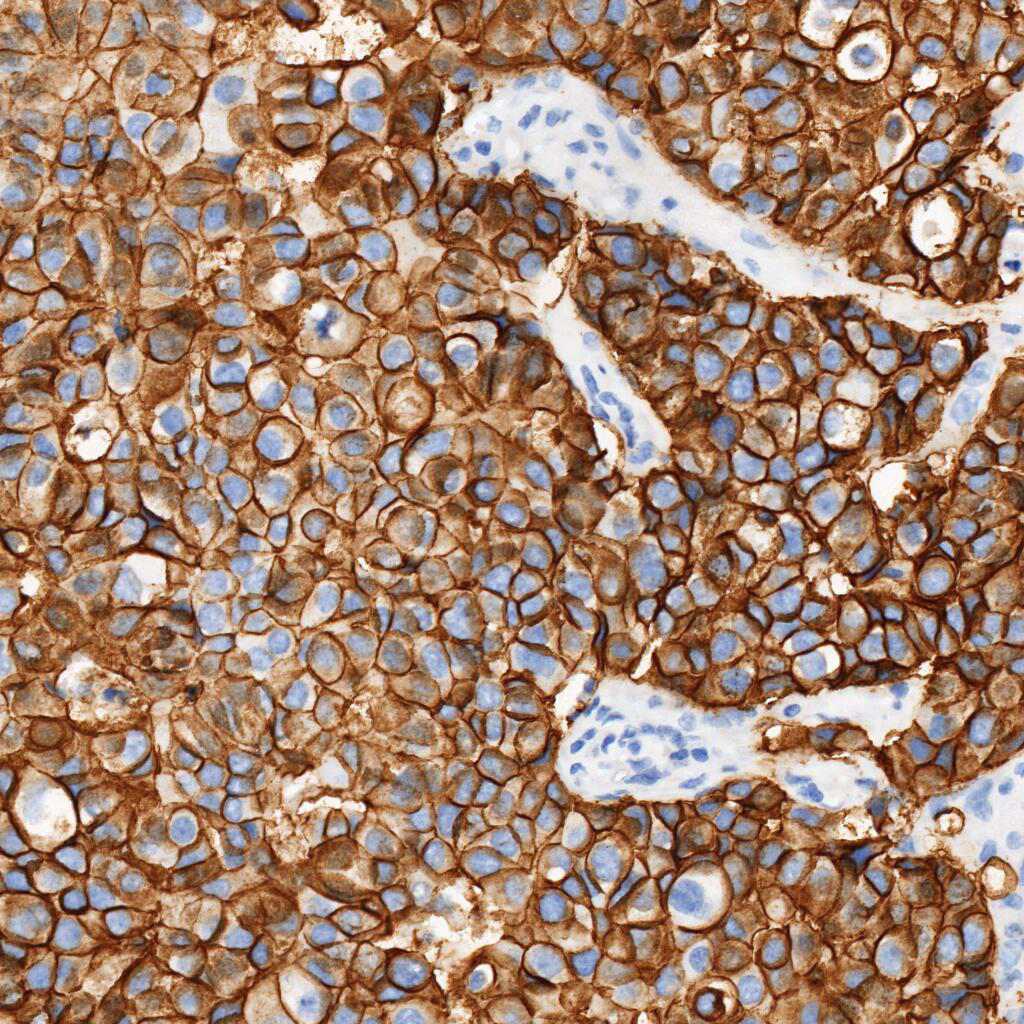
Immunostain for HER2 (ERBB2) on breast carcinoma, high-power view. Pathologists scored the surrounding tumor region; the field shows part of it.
The region is positive for HER2 by immunohistochemistry (score 3+). A patient's HER2 score is read over the whole tumor, not one field.